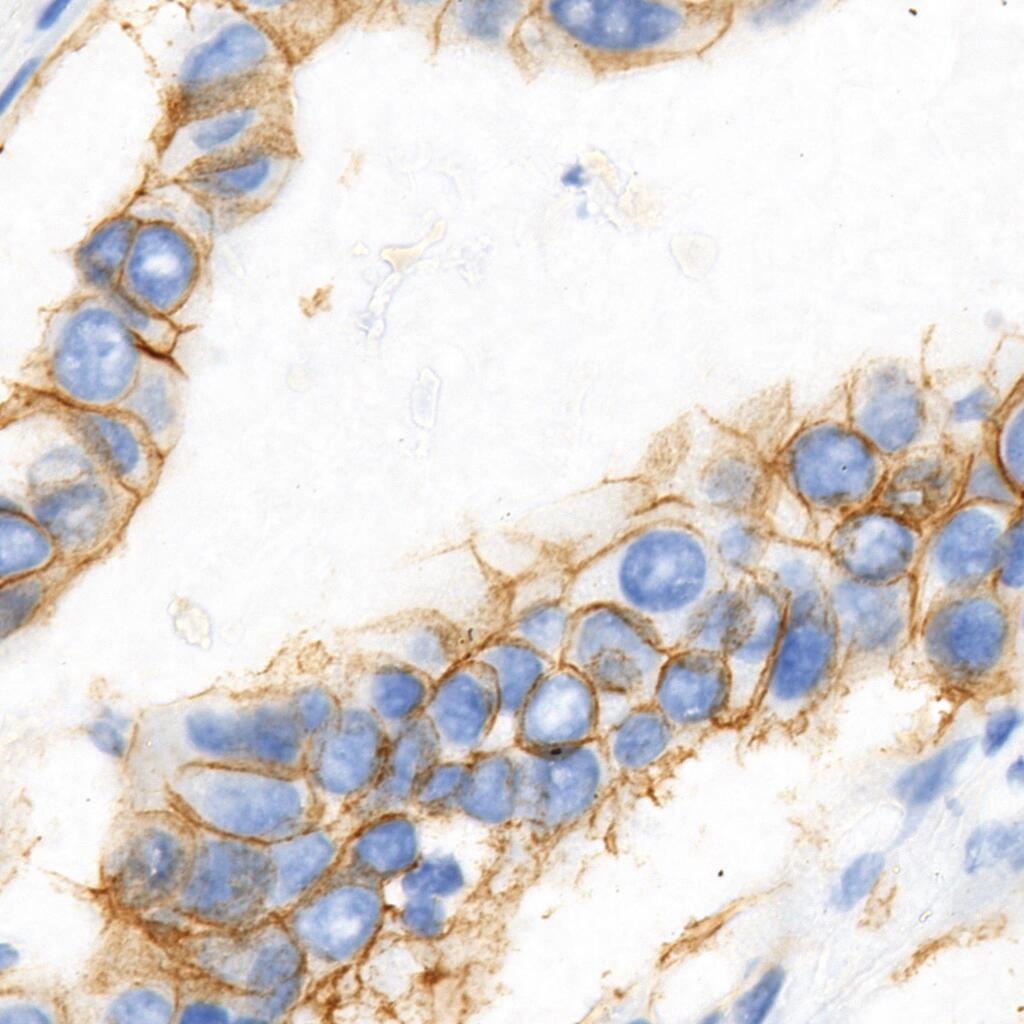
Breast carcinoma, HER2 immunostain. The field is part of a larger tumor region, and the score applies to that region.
IHC score of the tumor region: 2+
Interpretation: equivocal. In situ hybridization is needed.